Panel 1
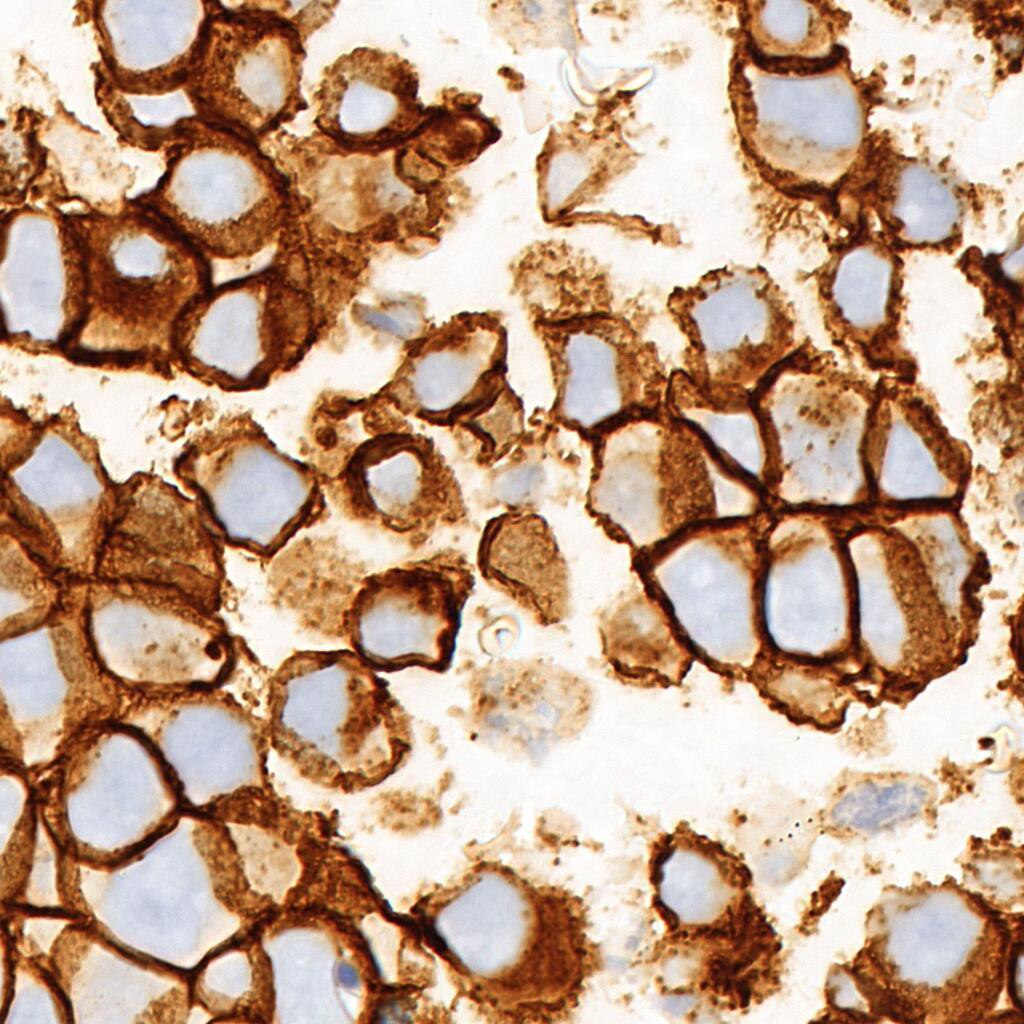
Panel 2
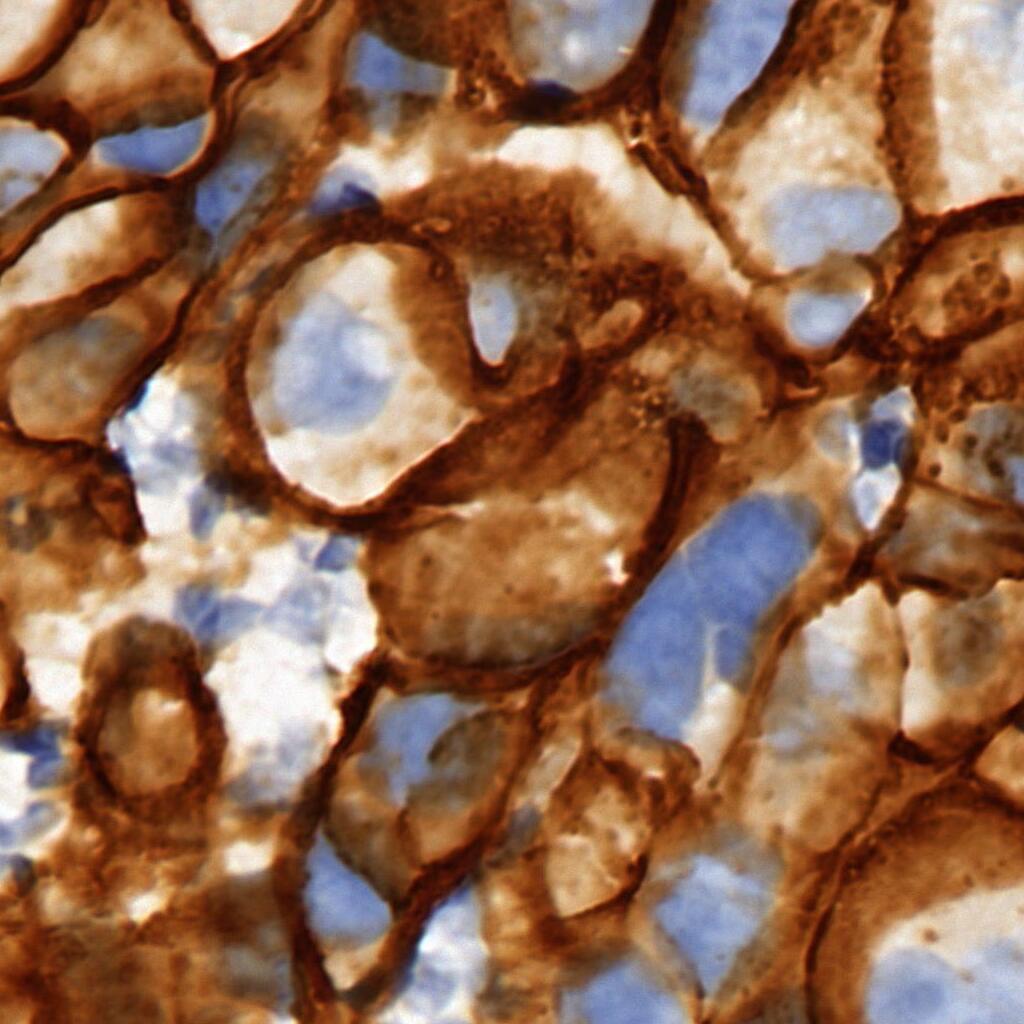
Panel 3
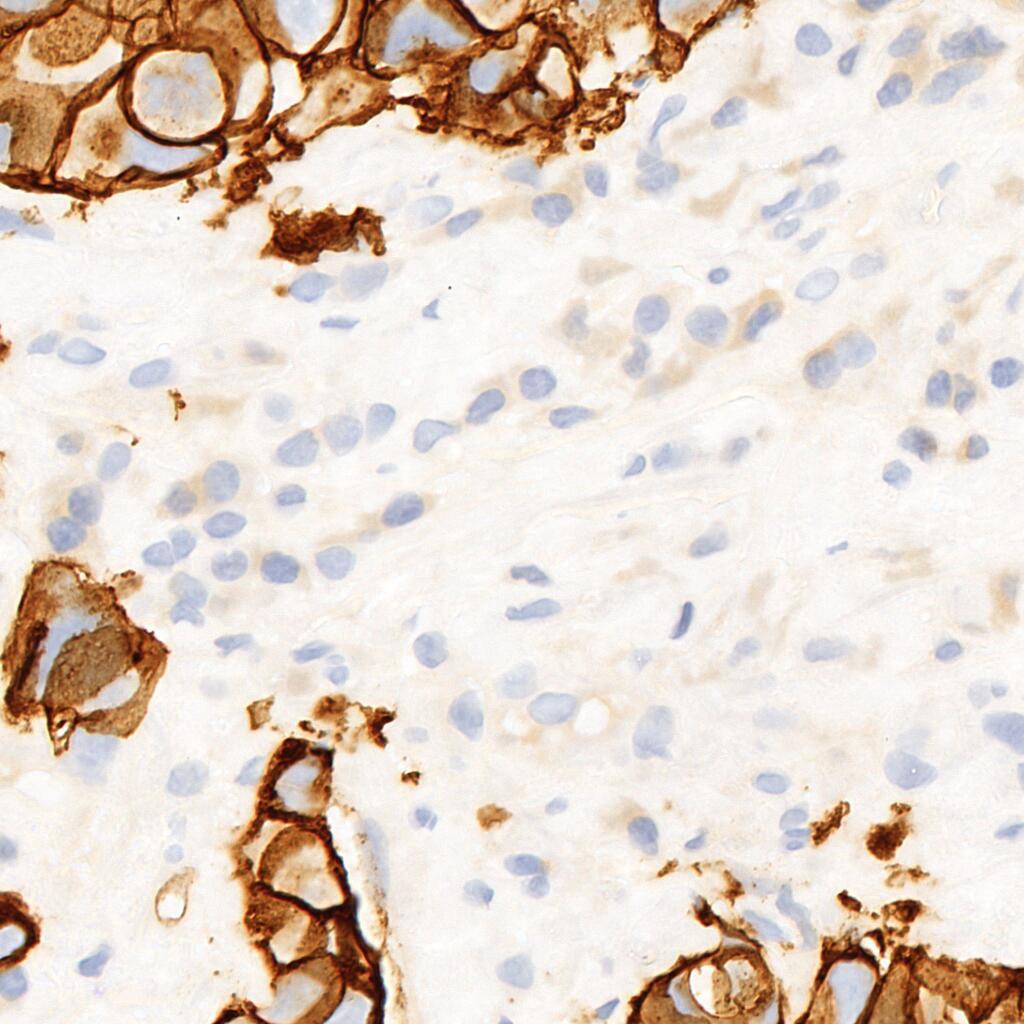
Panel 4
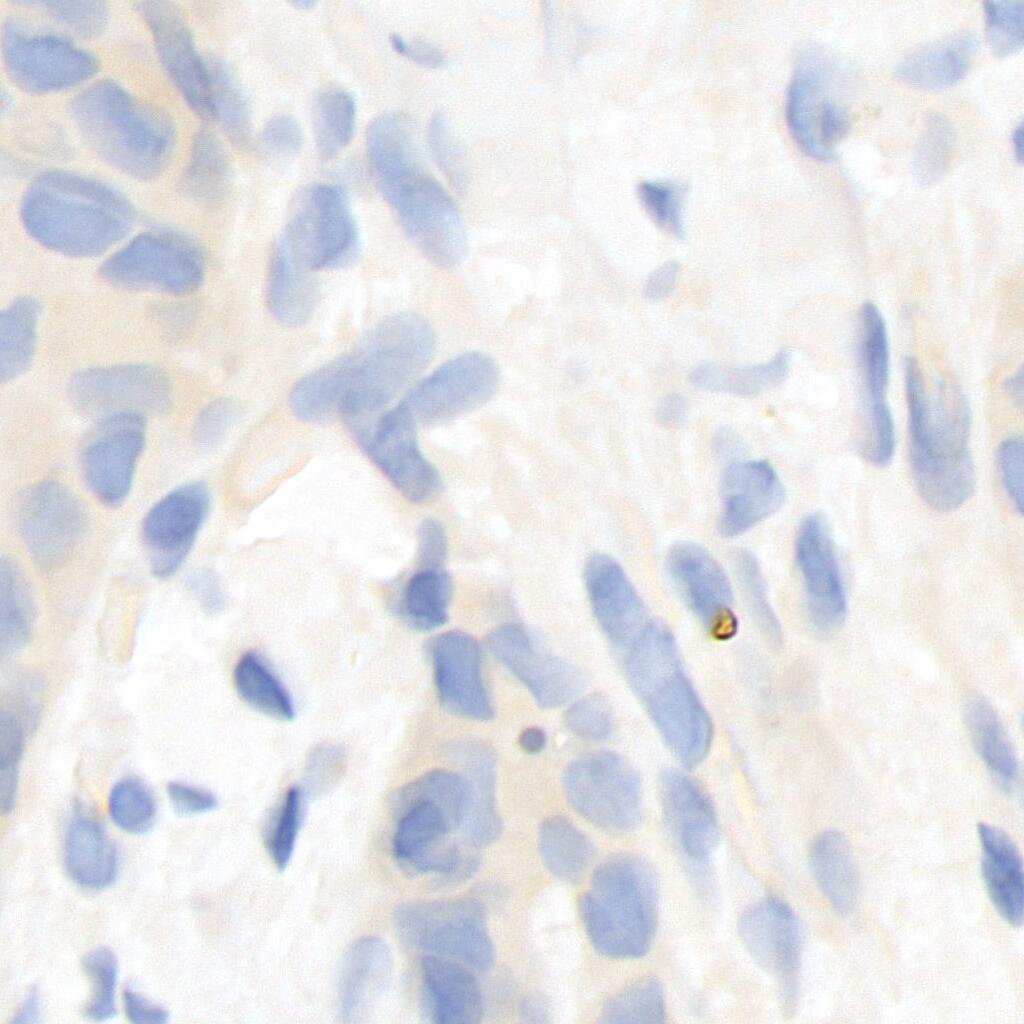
Breast carcinoma, HER2 immunostain.
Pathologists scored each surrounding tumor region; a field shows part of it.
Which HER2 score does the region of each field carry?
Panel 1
The region is positive for HER2 by immunohistochemistry (score 3+).
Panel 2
IHC score of the tumor region: 3+, positive.
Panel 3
IHC score of the tumor region: 3+, positive. This score means strong, complete circumferential membrane staining in more than 10% of tumor cells.
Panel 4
IHC score of the tumor region: 0, negative.